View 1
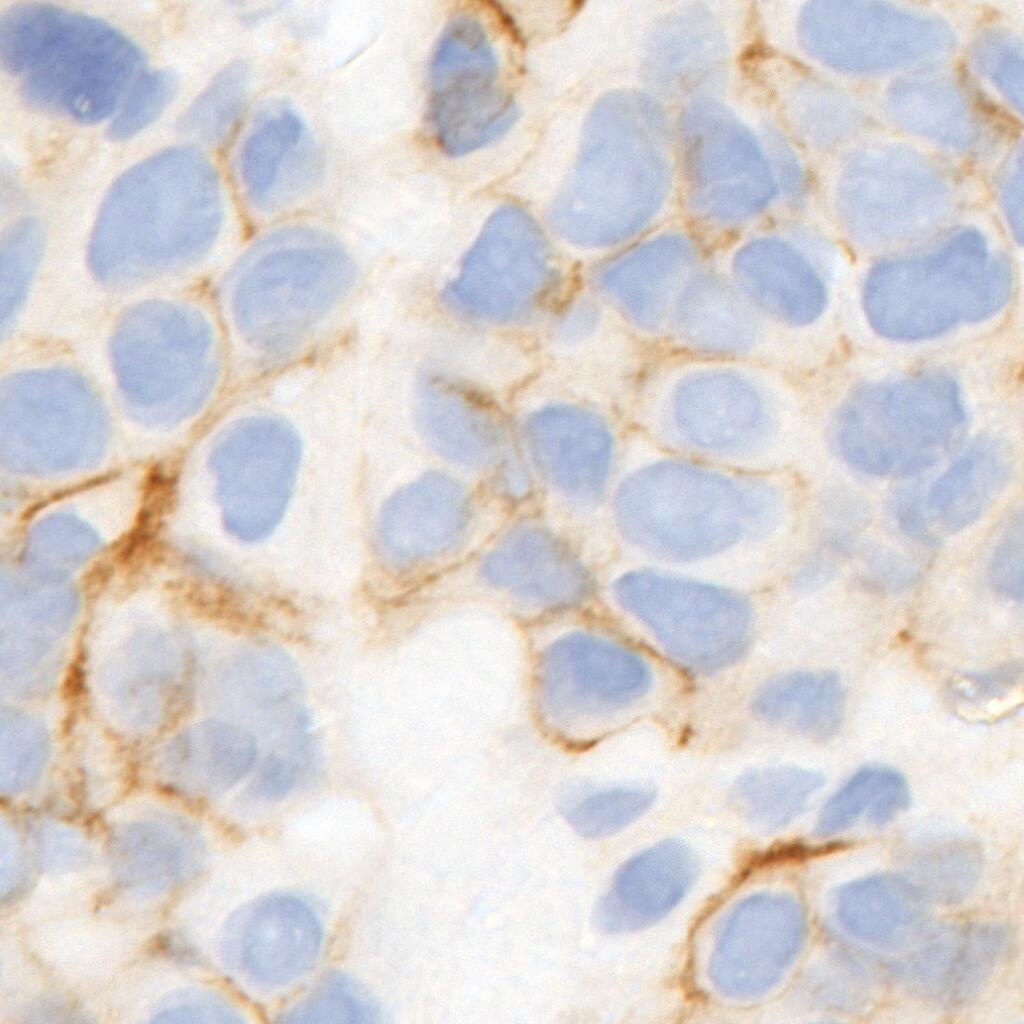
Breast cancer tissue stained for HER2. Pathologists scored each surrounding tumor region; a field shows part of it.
The region is negative for HER2 by immunohistochemistry (score 1+).
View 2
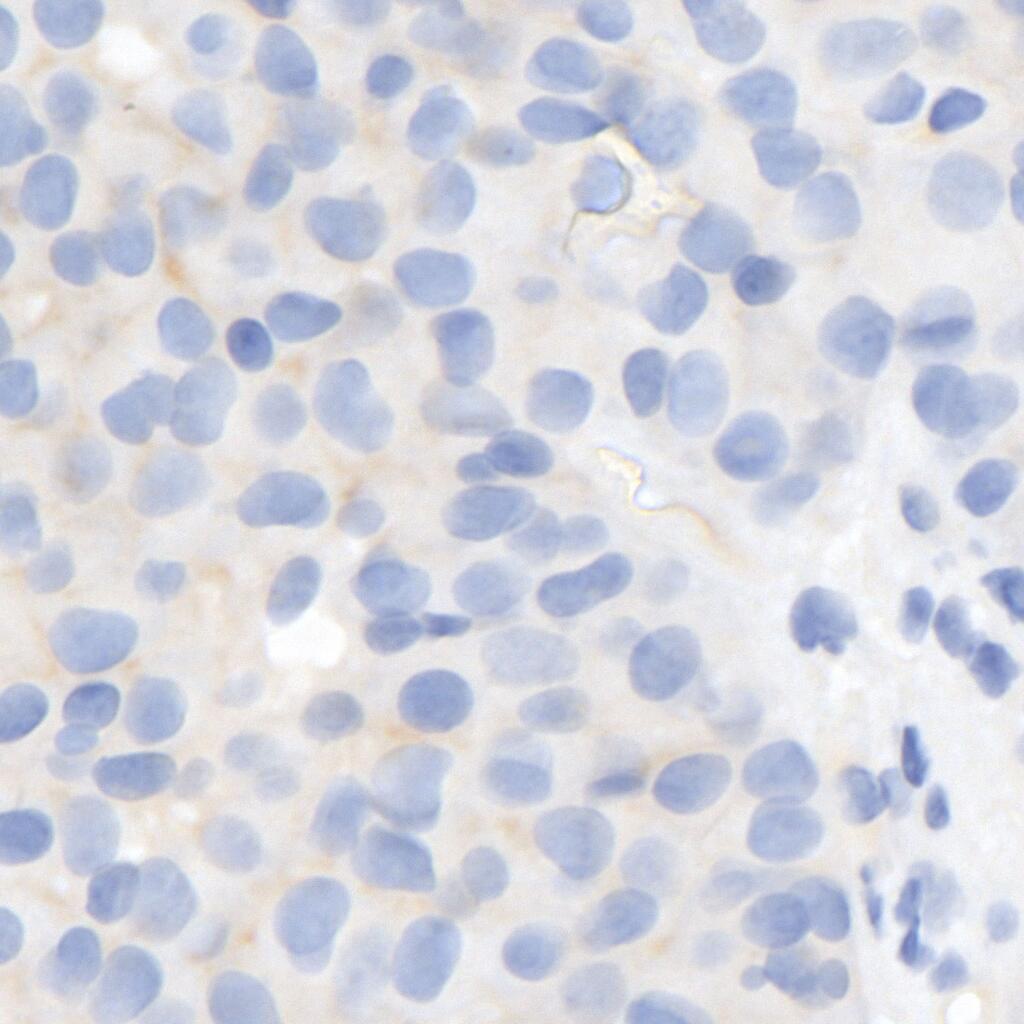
The region scores 0, which is negative.
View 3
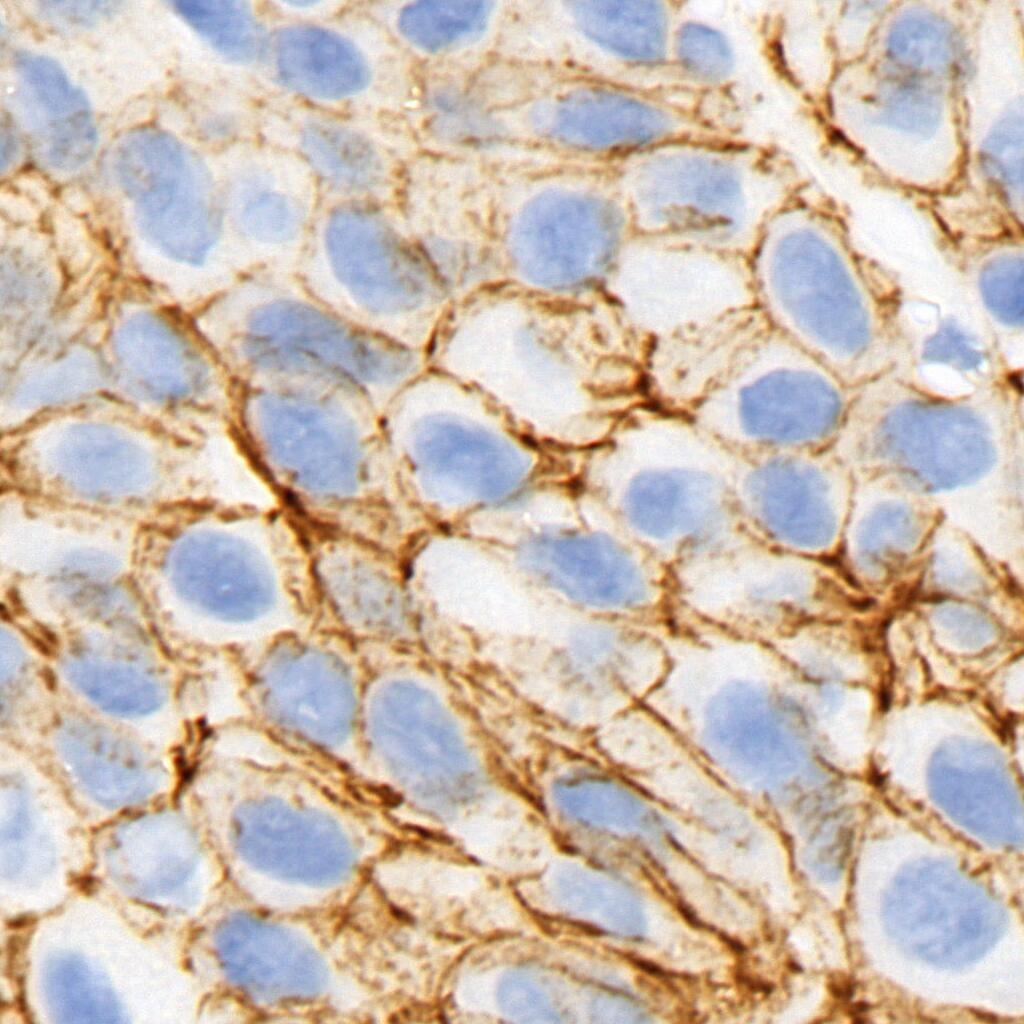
HER2 score of the region: 2+, equivocal.